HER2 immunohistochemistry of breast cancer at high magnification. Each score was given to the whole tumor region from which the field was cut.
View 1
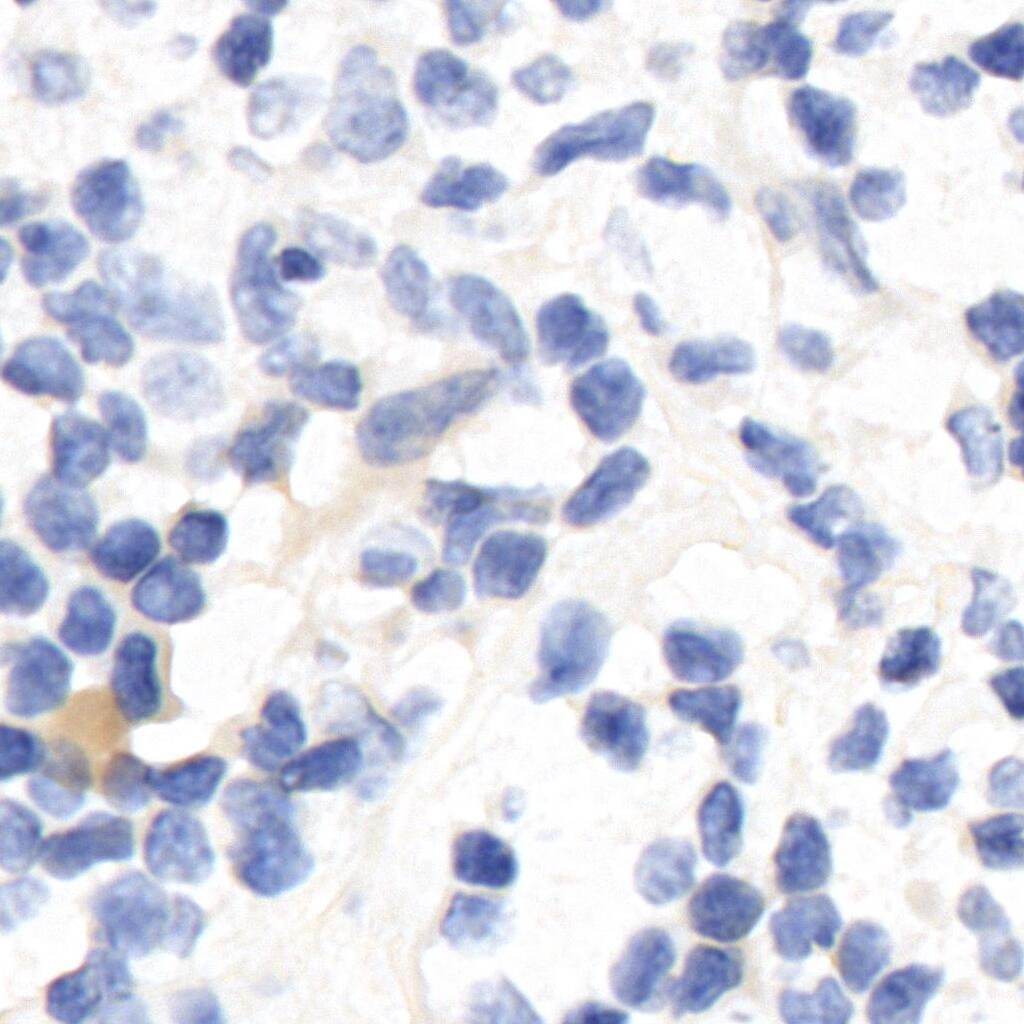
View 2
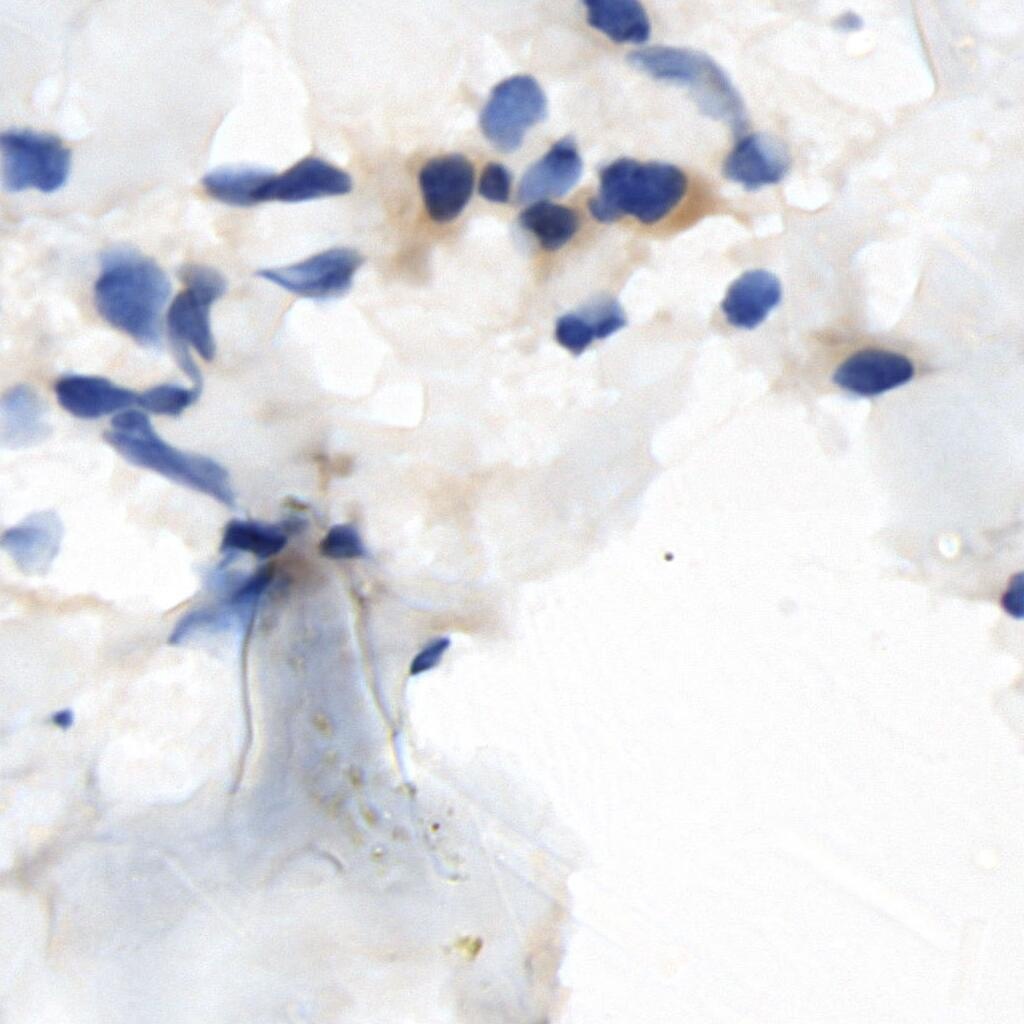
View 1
{"region_her2_ihc_score": "0", "interpretation": "negative"}
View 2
{"region_her2_ihc_score": "0", "interpretation": "negative"}